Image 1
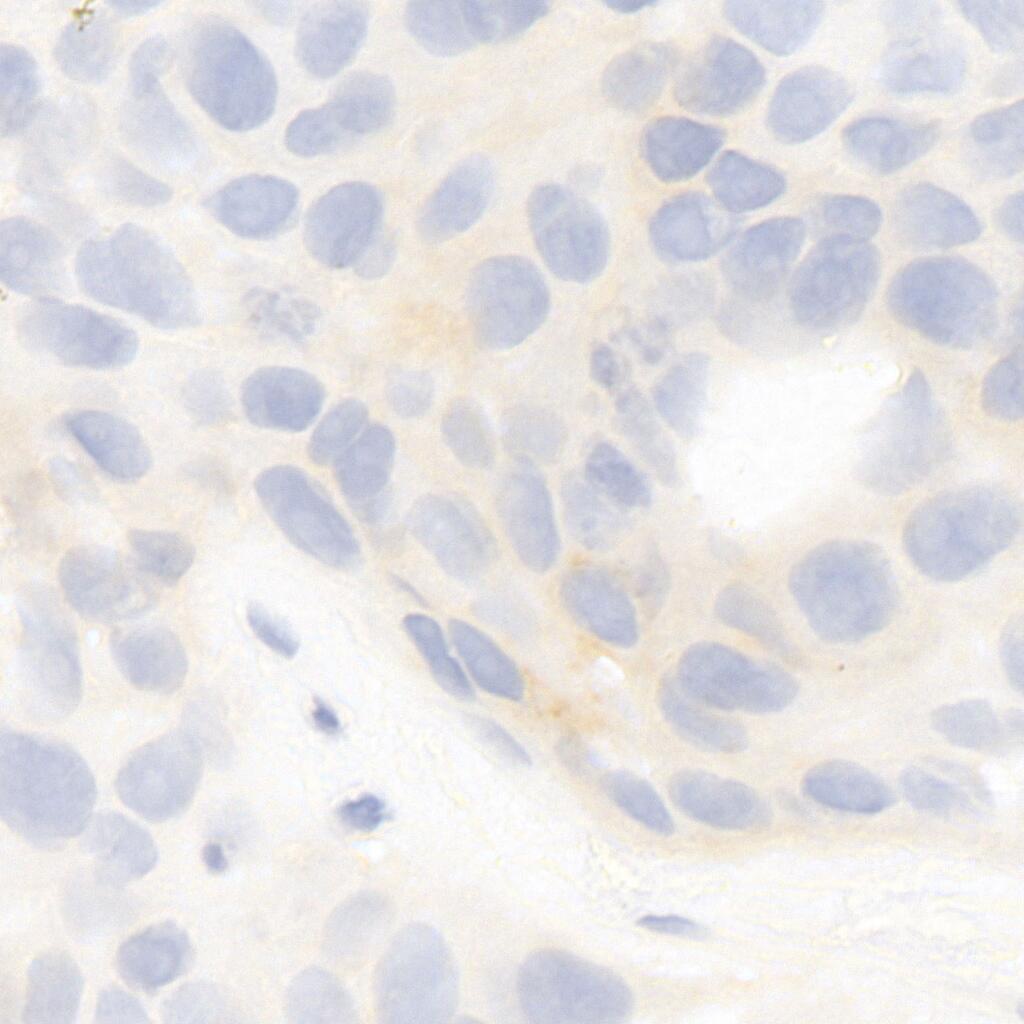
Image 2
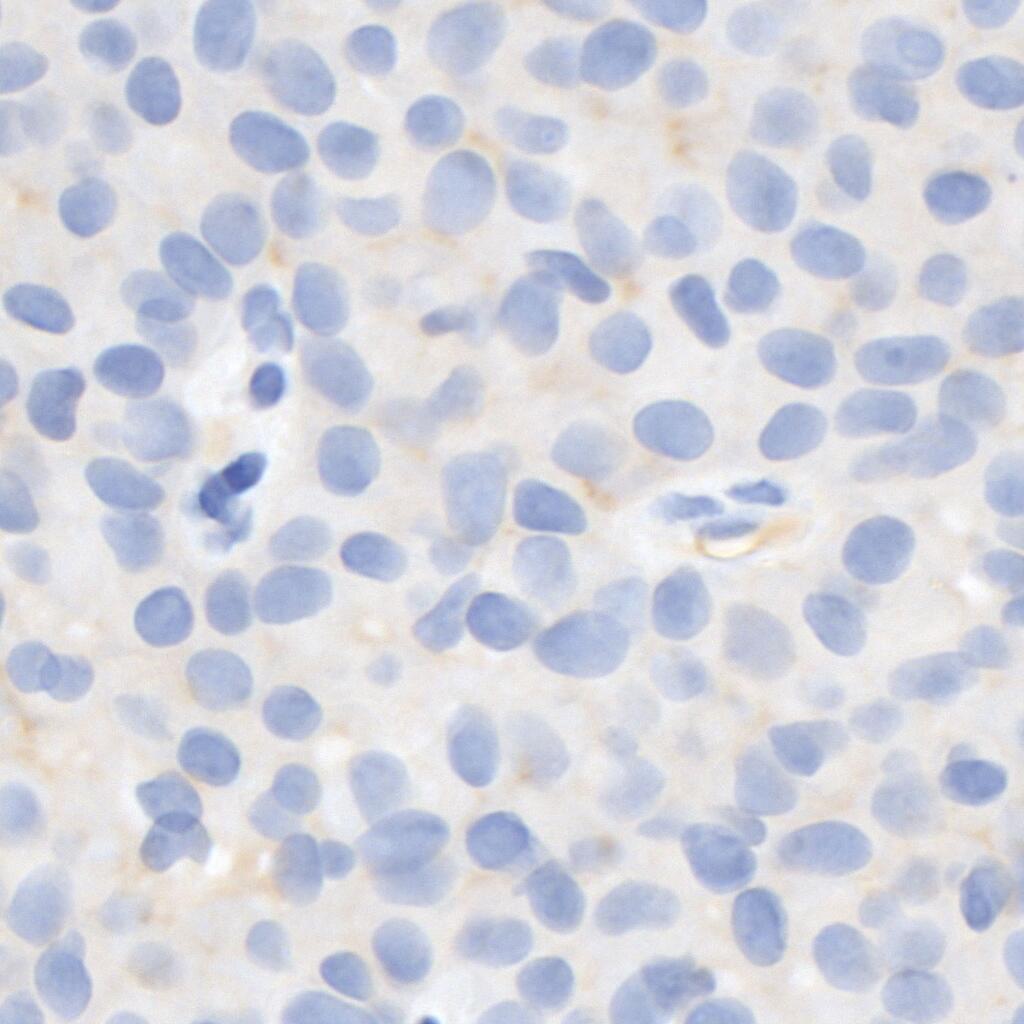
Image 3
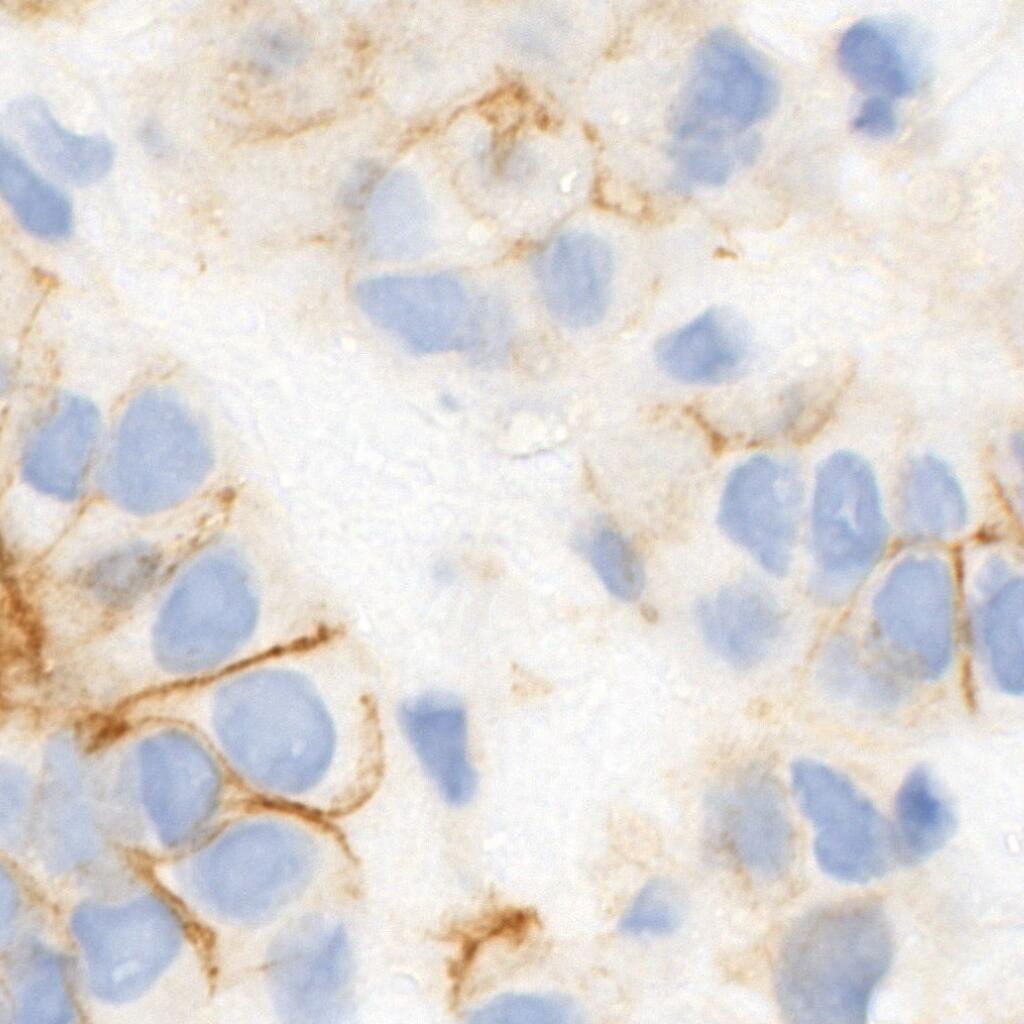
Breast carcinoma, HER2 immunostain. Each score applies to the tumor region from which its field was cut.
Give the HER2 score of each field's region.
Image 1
The region is negative for HER2 by immunohistochemistry (score 0).
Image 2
IHC score of the tumor region: 0, negative.
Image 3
Region's HER2 IHC score: 1+ (negative).